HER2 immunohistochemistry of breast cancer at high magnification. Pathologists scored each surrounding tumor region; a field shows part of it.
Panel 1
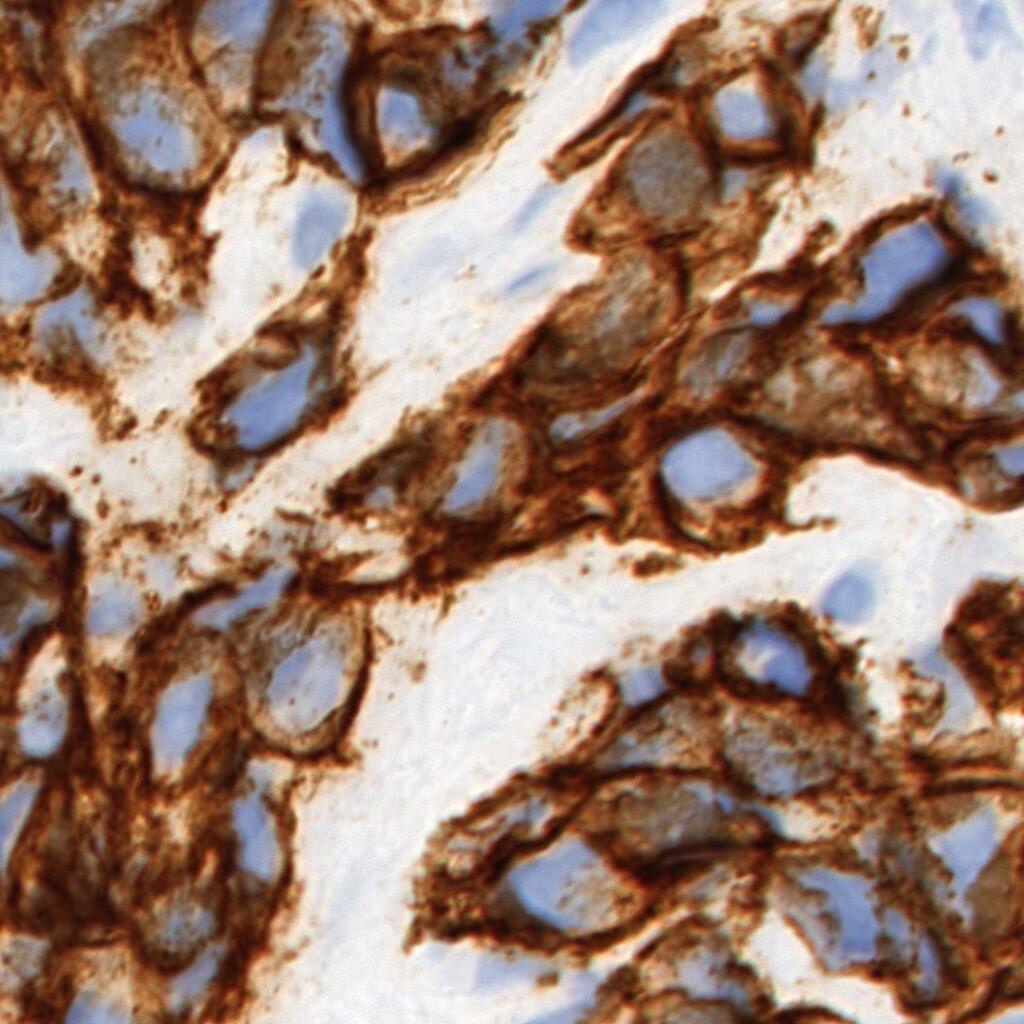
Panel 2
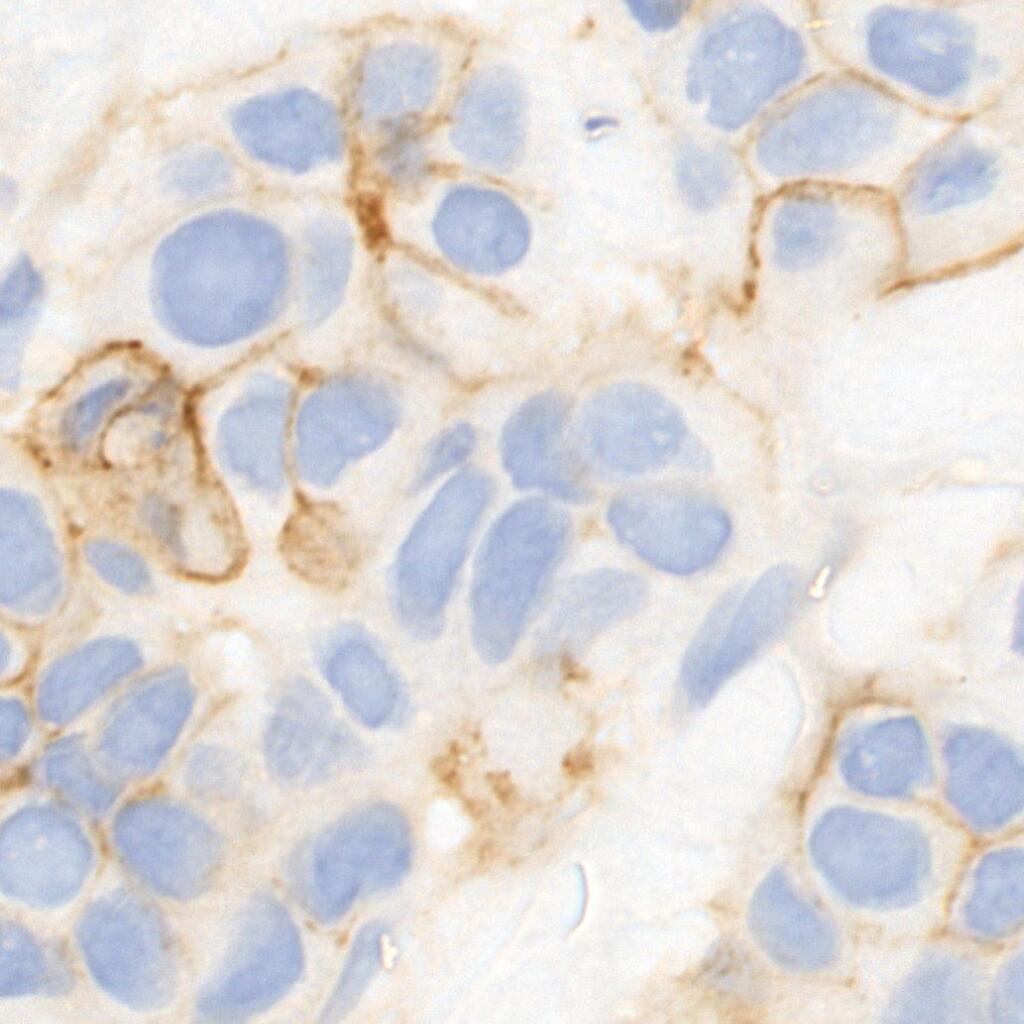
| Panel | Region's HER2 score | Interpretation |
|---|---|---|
| 1 | 3+ | positive |
| 2 | 1+ | negative |